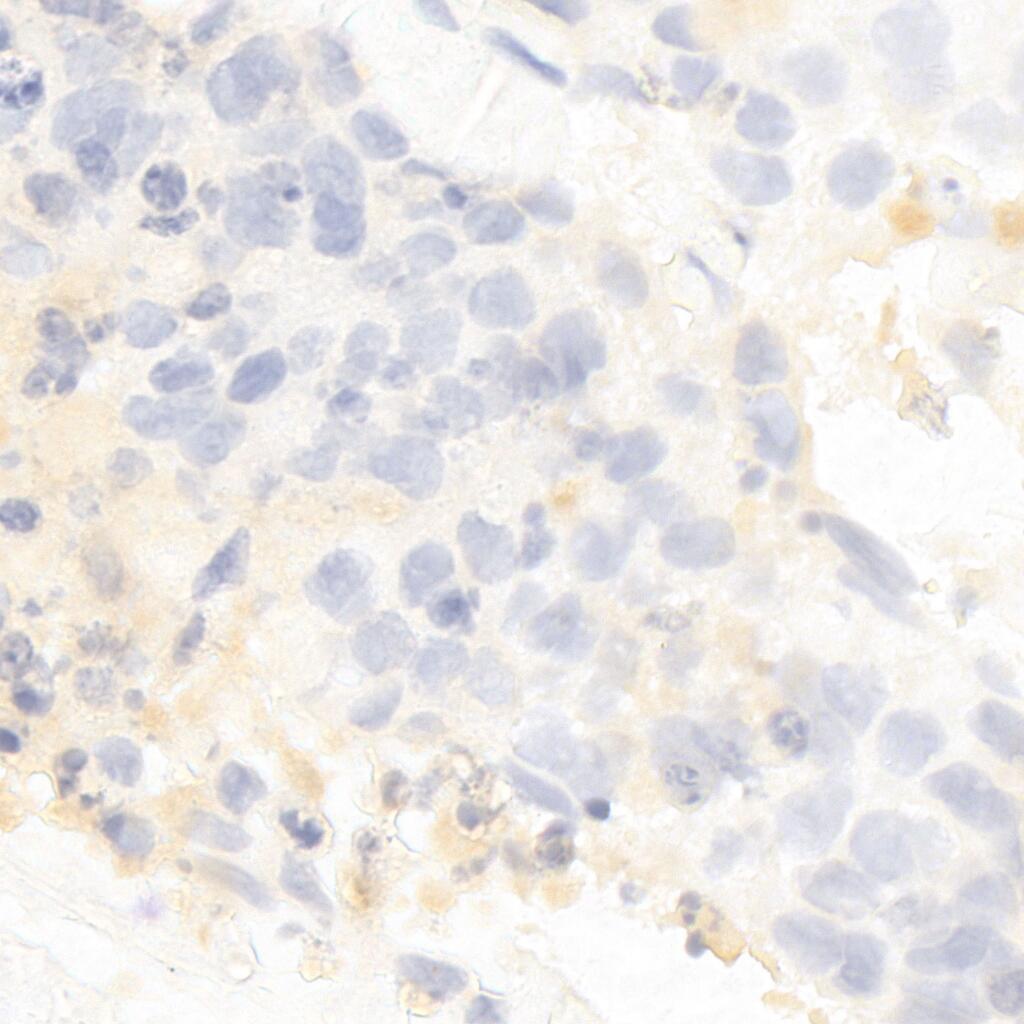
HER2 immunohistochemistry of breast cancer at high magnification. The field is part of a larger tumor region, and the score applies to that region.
IHC score of the tumor region: 0
Interpretation: negative